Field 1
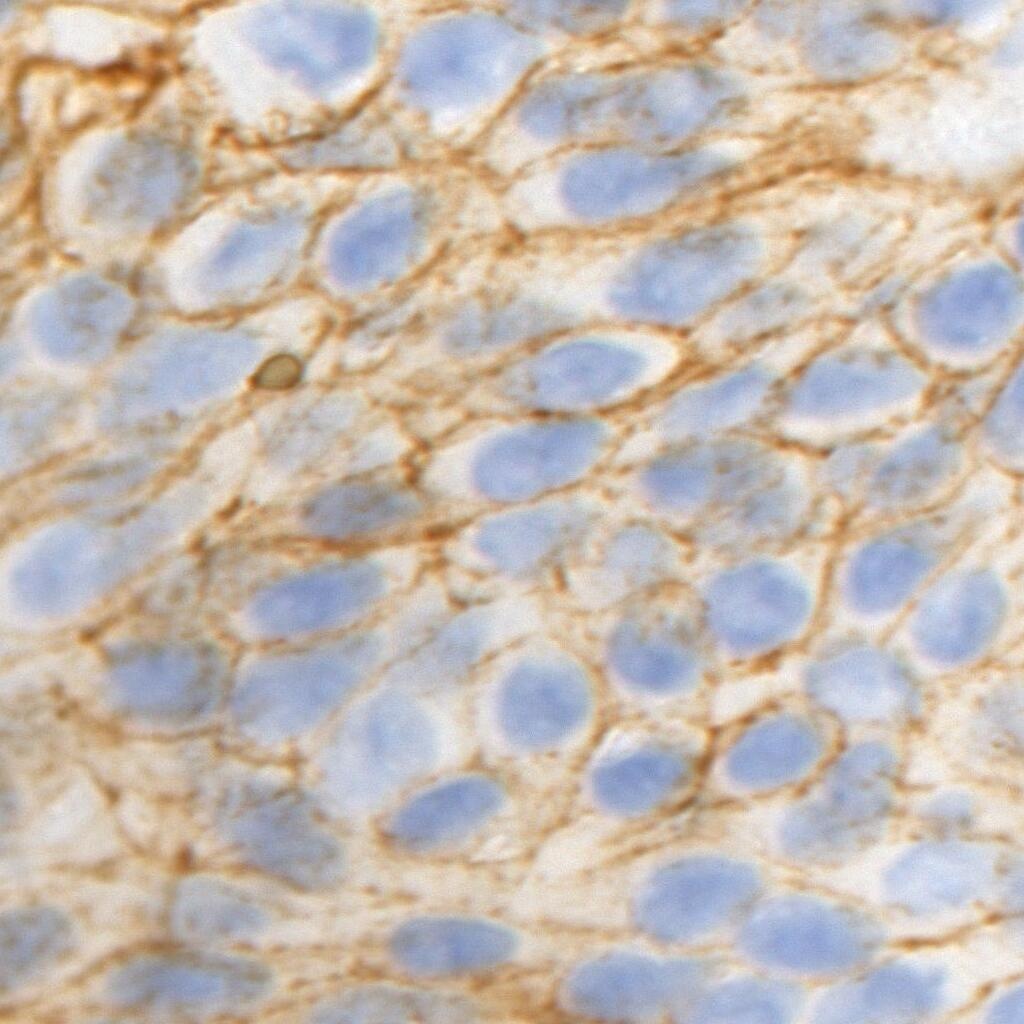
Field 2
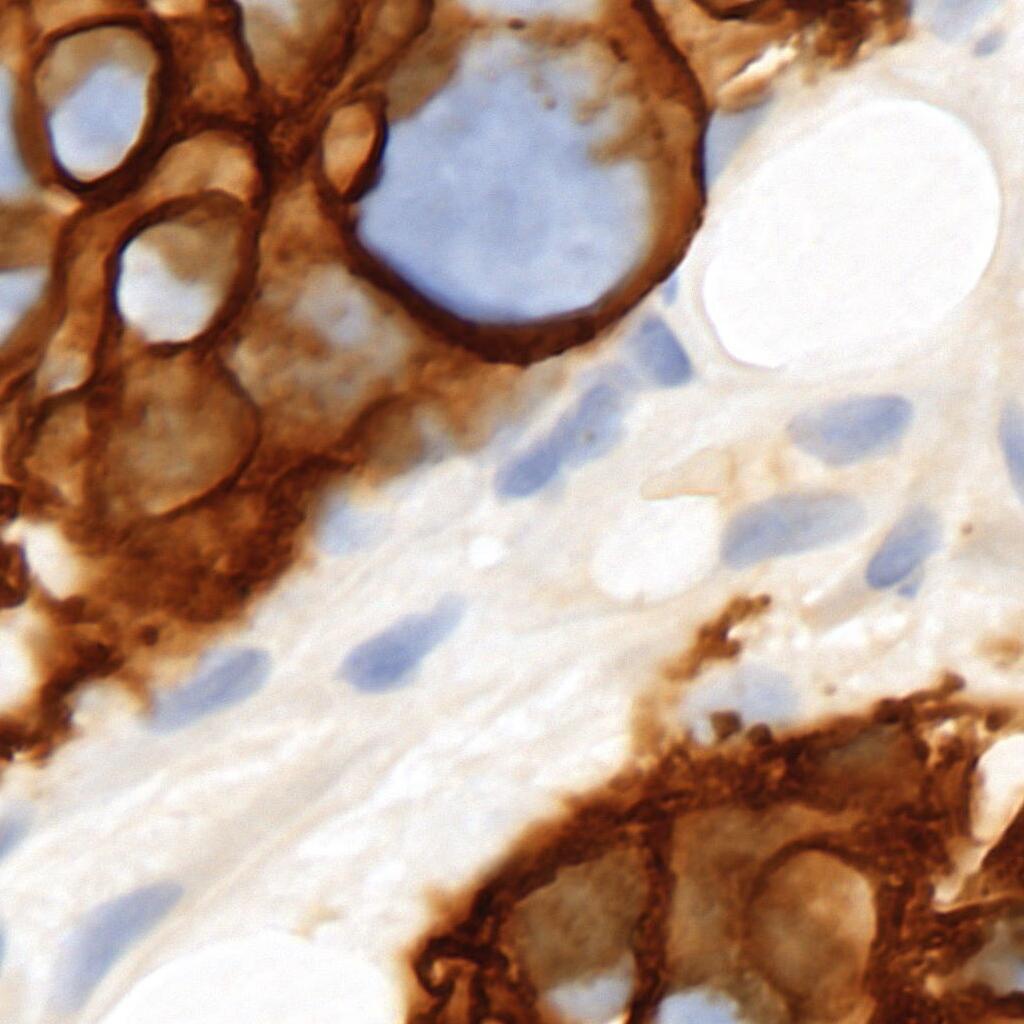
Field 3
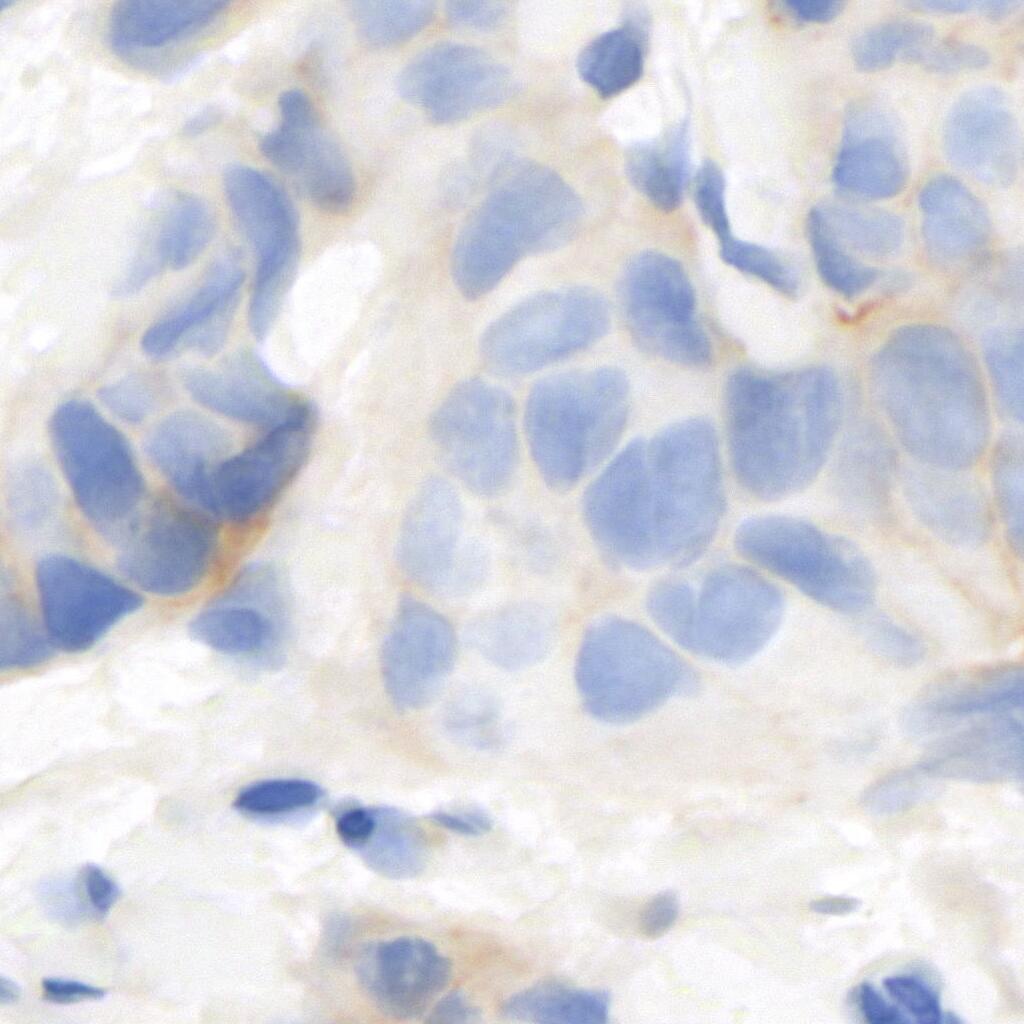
HER2 immunohistochemistry of breast cancer at high magnification.
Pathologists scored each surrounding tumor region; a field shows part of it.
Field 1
HER2 score of the region: 2+
Interpretation: equivocal
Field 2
Region's HER2 IHC score: 3+
Interpretation: positive
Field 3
Region's HER2 IHC score: 1+
Interpretation: negative